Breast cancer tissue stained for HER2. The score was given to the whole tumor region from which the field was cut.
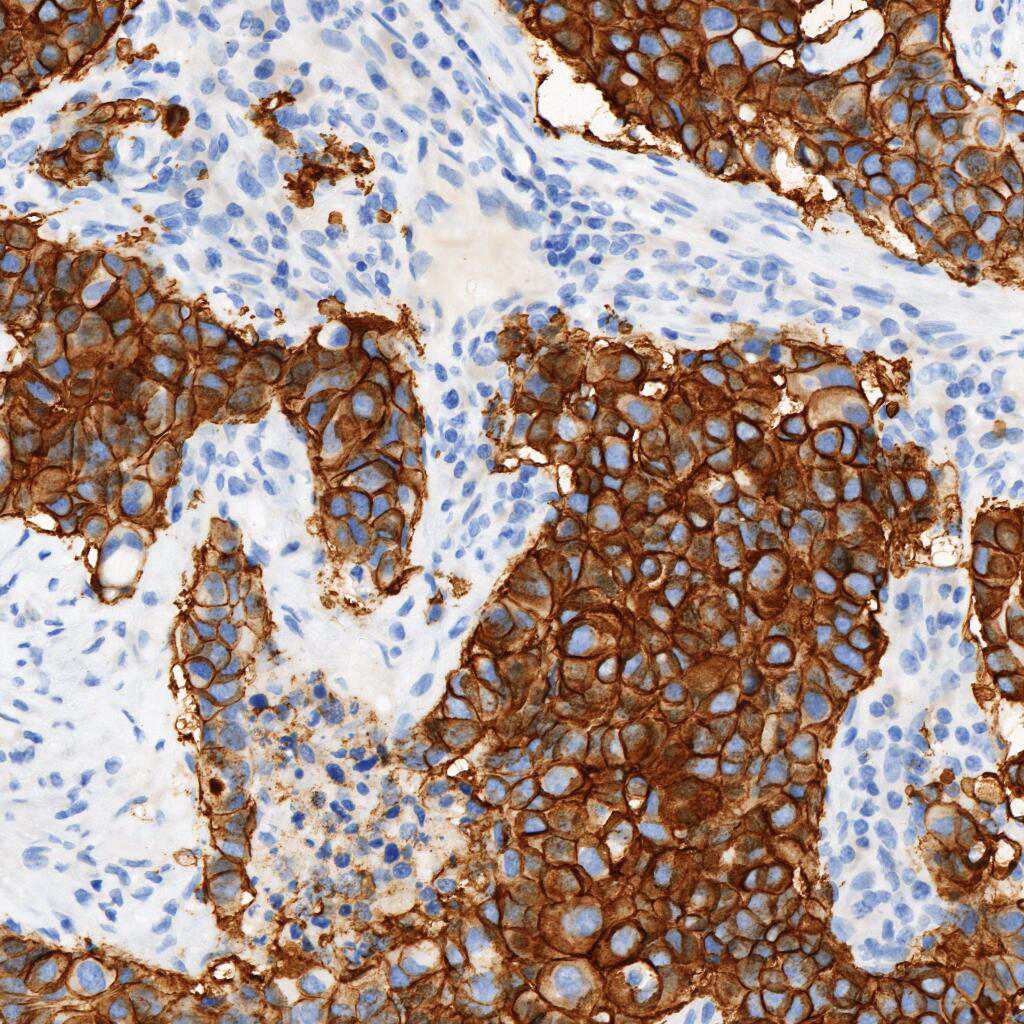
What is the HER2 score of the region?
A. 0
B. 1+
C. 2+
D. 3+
D. 3+